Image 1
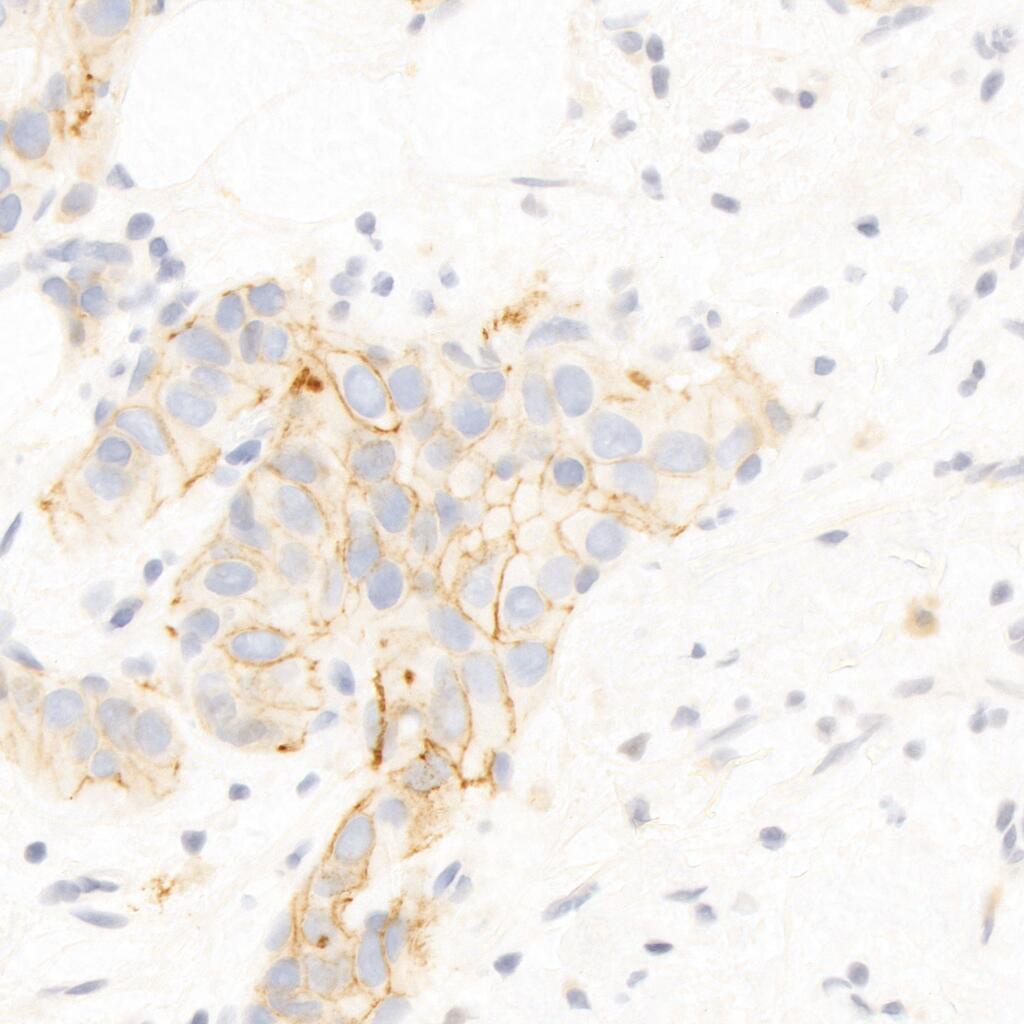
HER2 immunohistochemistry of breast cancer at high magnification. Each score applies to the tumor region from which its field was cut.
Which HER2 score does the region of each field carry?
The region is negative for HER2 by immunohistochemistry (score 1+).
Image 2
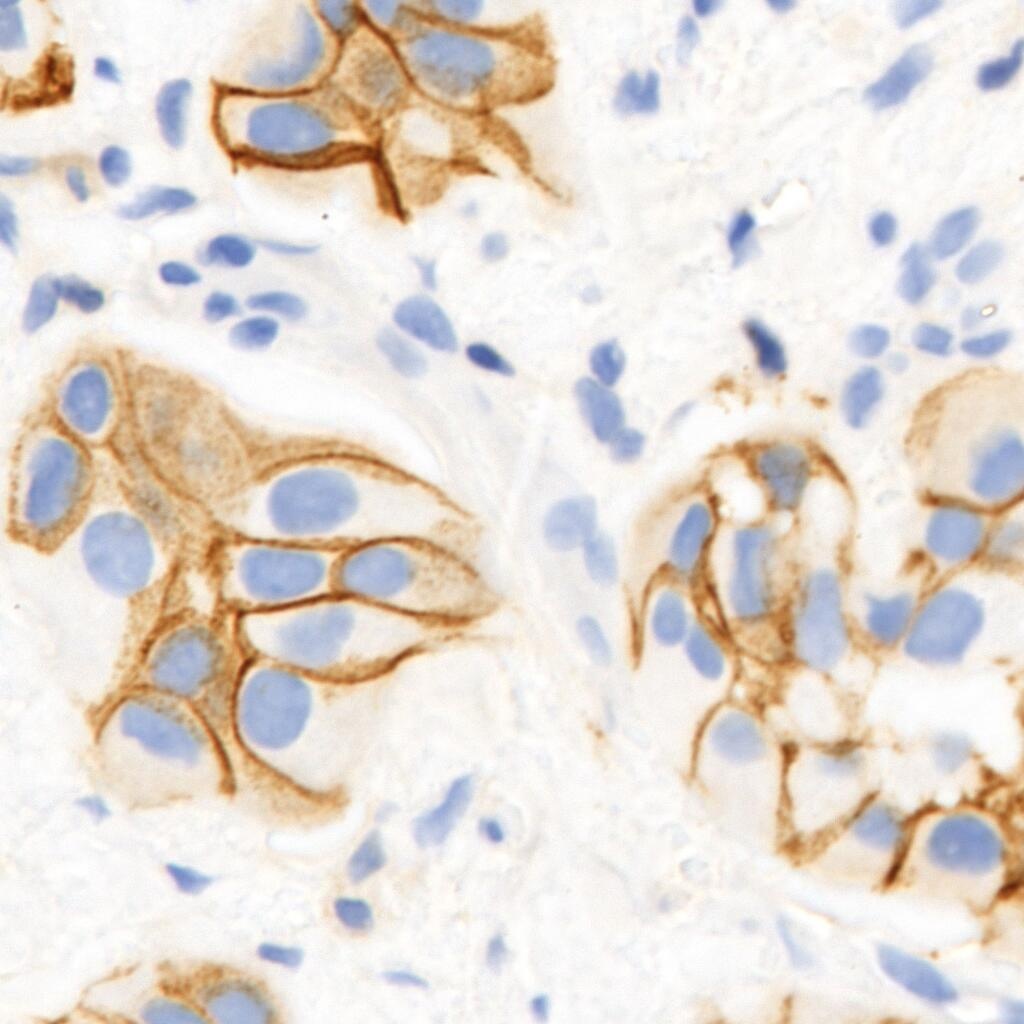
The region is equivocal for HER2 by immunohistochemistry (score 2+).
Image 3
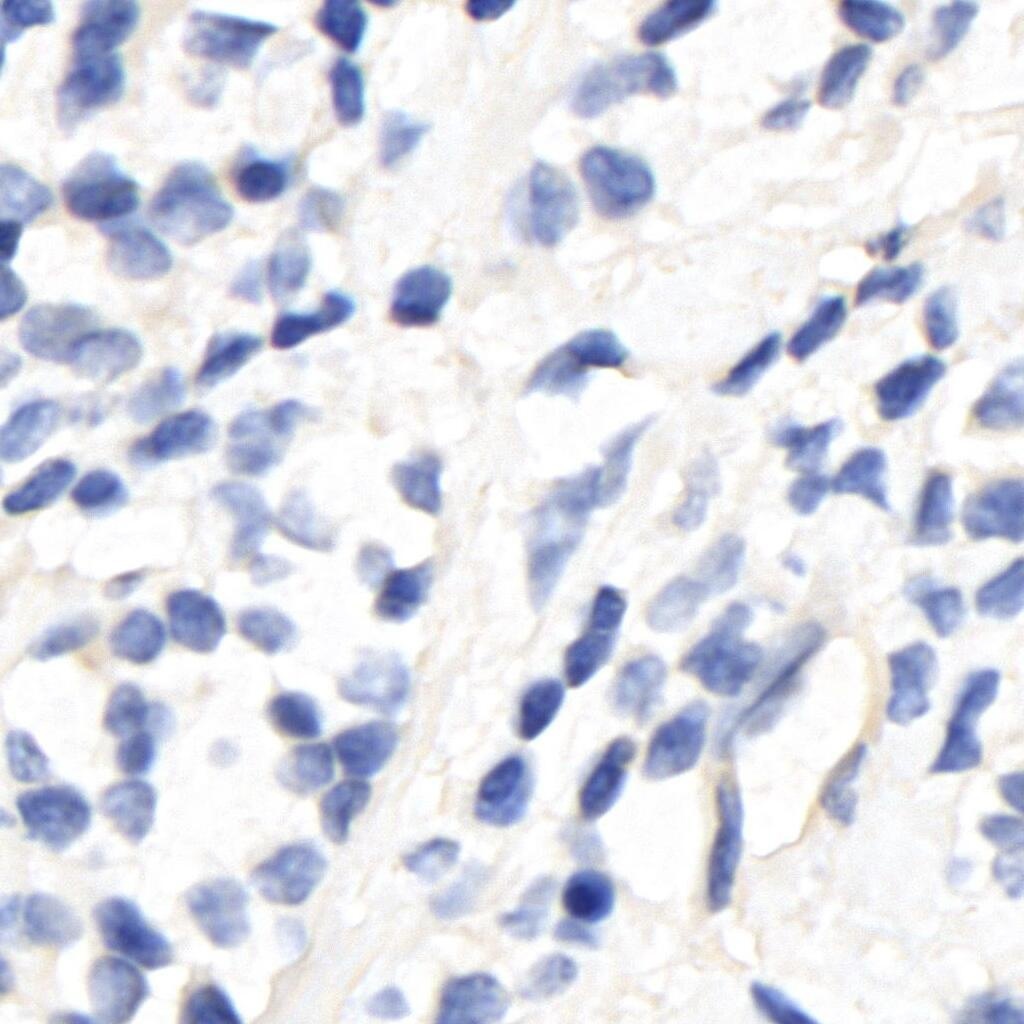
The region scores 0, which is negative.